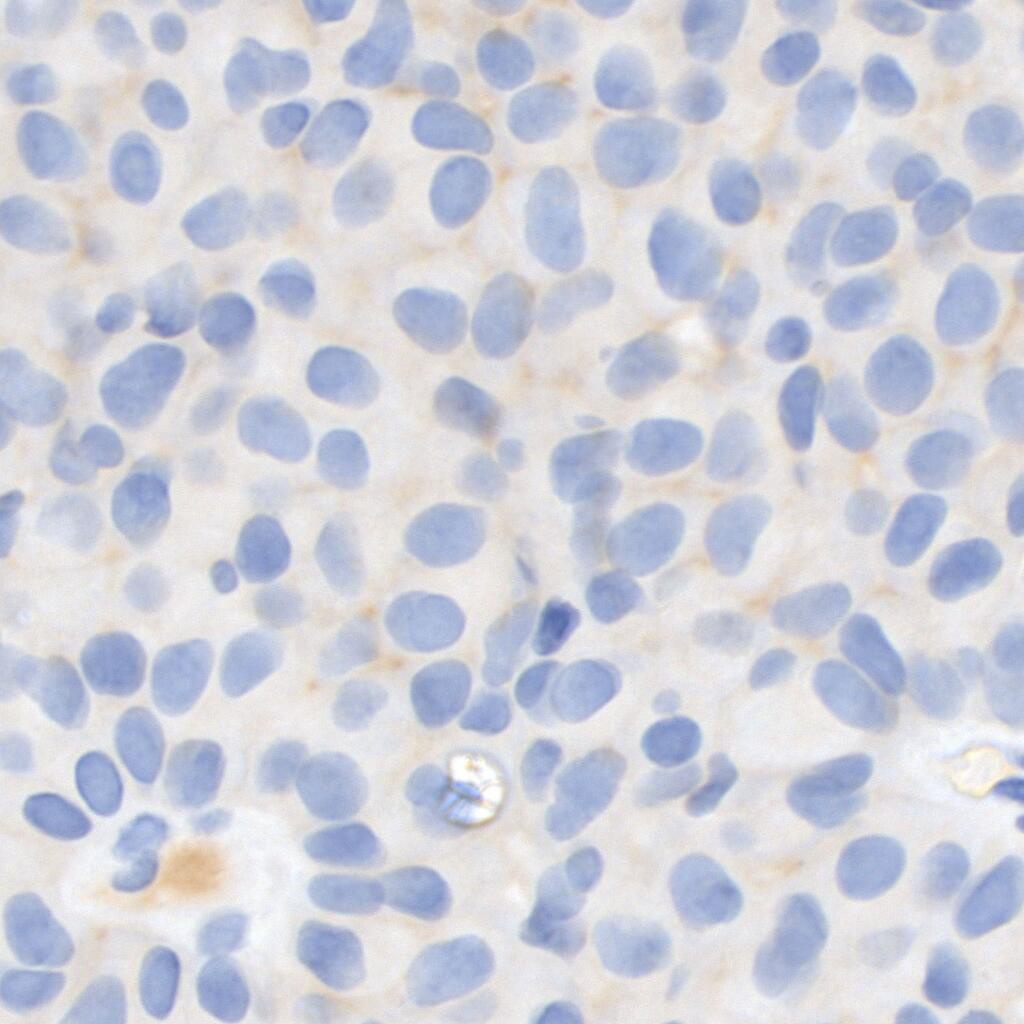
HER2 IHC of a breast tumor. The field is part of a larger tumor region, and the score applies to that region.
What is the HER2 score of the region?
The region scores 0, which is negative.